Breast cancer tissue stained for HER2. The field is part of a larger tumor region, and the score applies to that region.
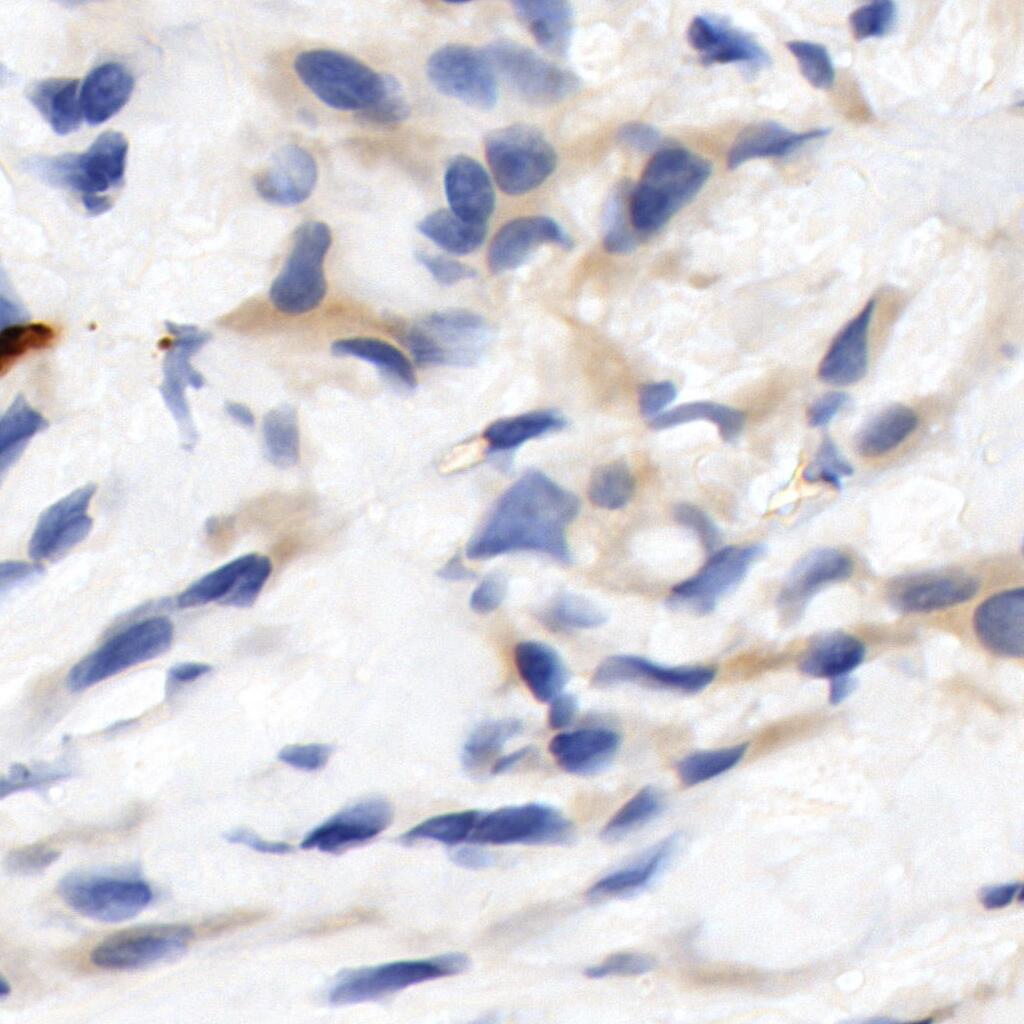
IHC score of the tumor region: 0
Interpretation: negative